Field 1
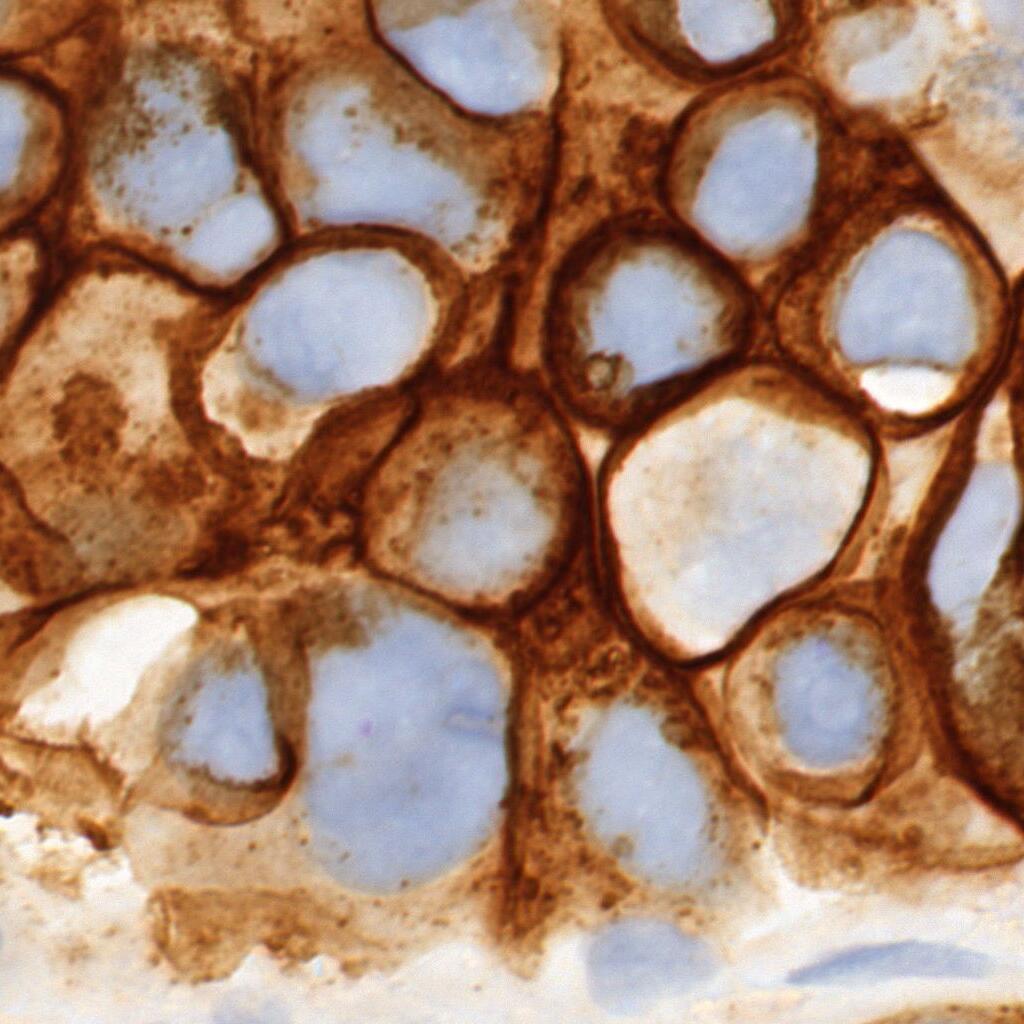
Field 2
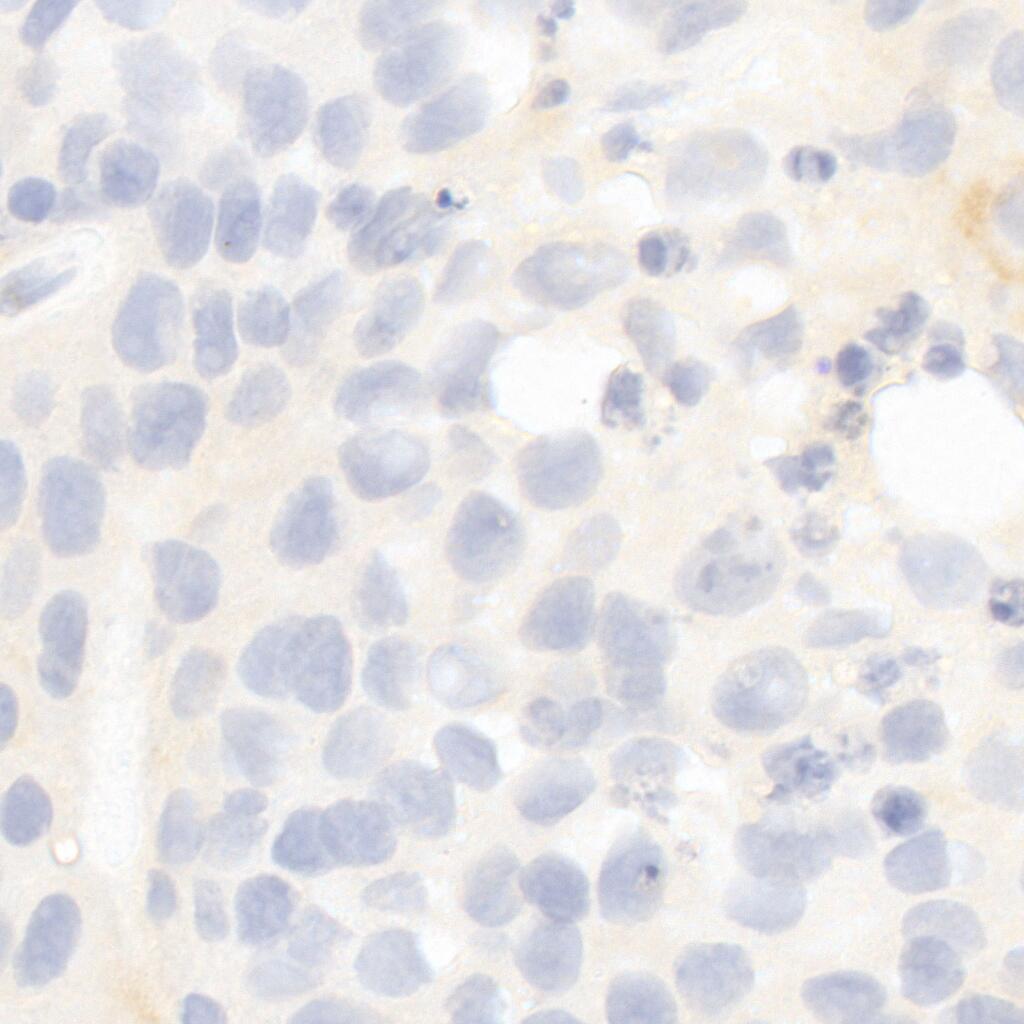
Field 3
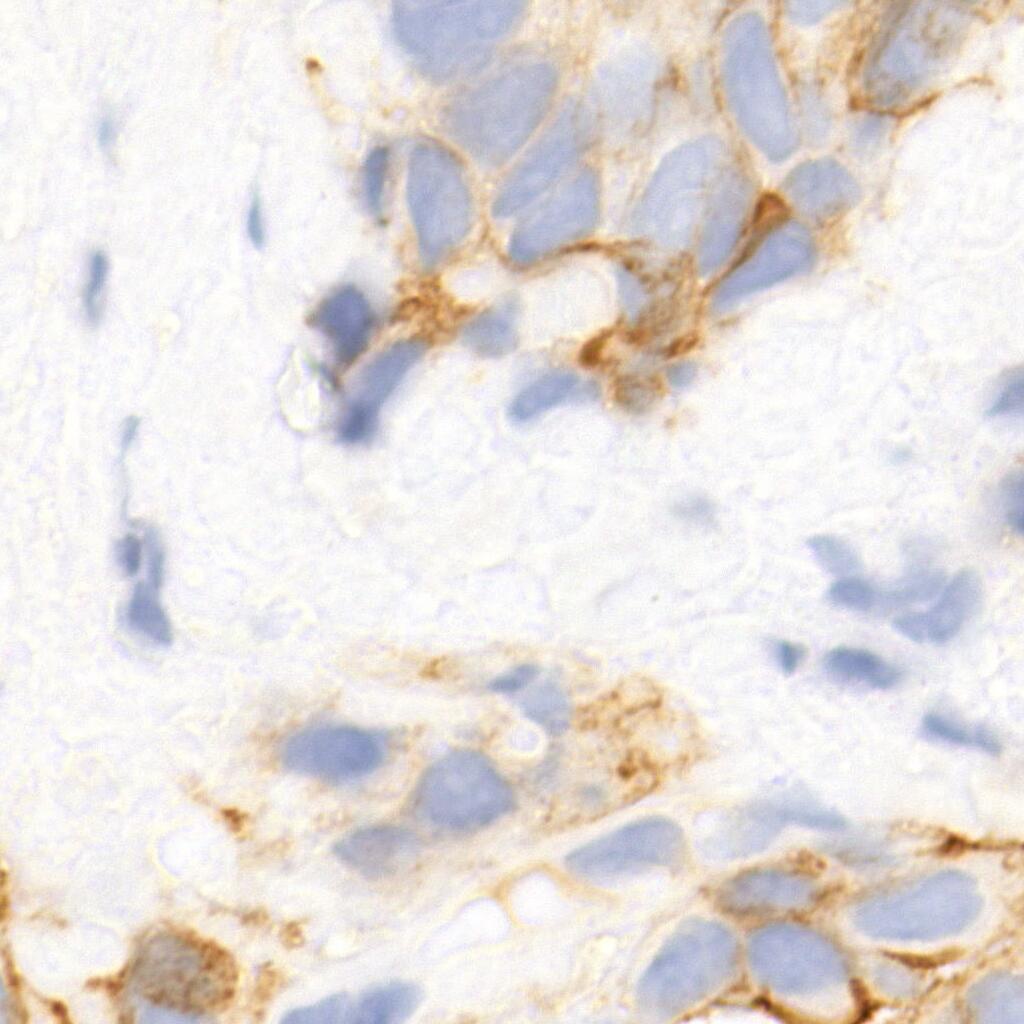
Breast carcinoma, HER2 immunostain.
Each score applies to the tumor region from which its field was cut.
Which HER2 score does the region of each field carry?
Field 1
HER2 score of the region: 3+ (positive). A patient's HER2 score is read over the whole tumor, not one field.
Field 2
IHC score of the tumor region: 0, negative.
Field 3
IHC score of the tumor region: 1+ (negative).